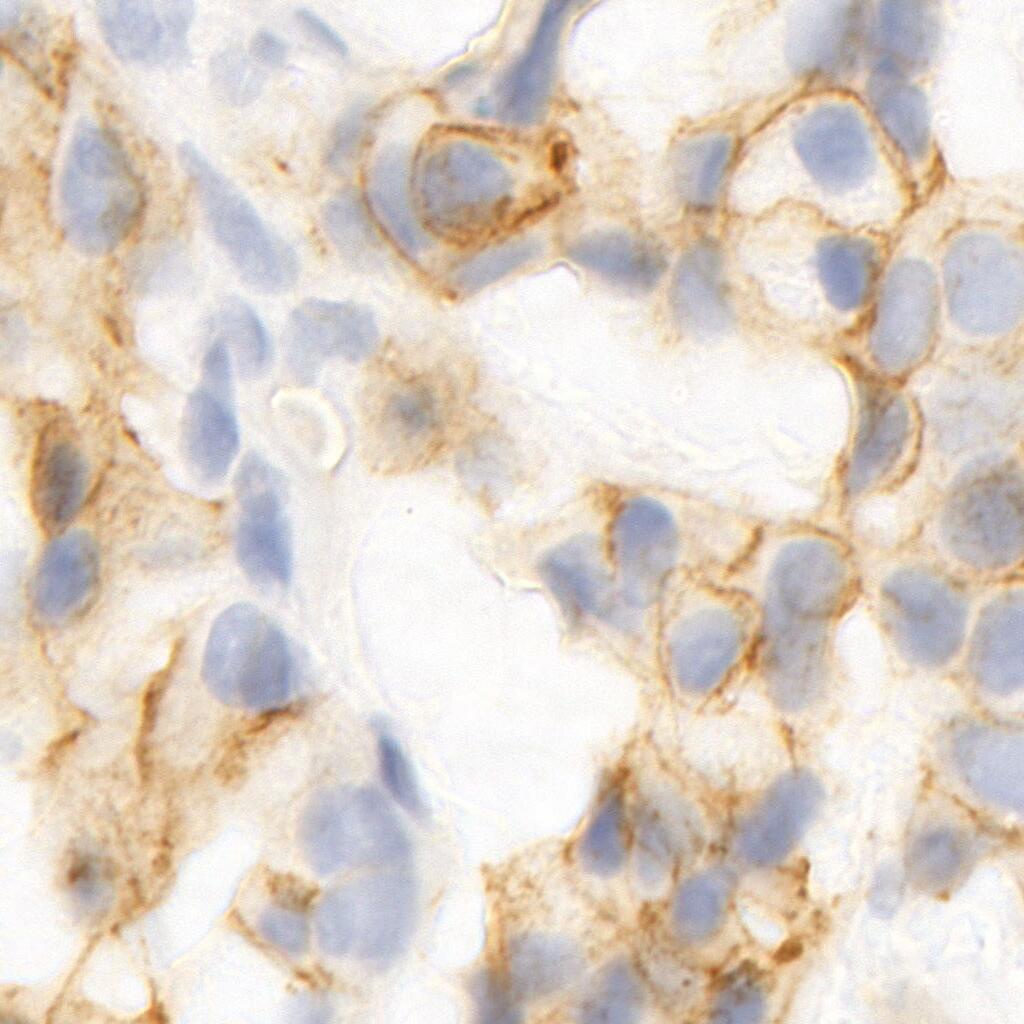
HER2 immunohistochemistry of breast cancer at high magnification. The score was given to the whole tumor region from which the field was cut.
IHC score of the tumor region: 1+
Interpretation: negative